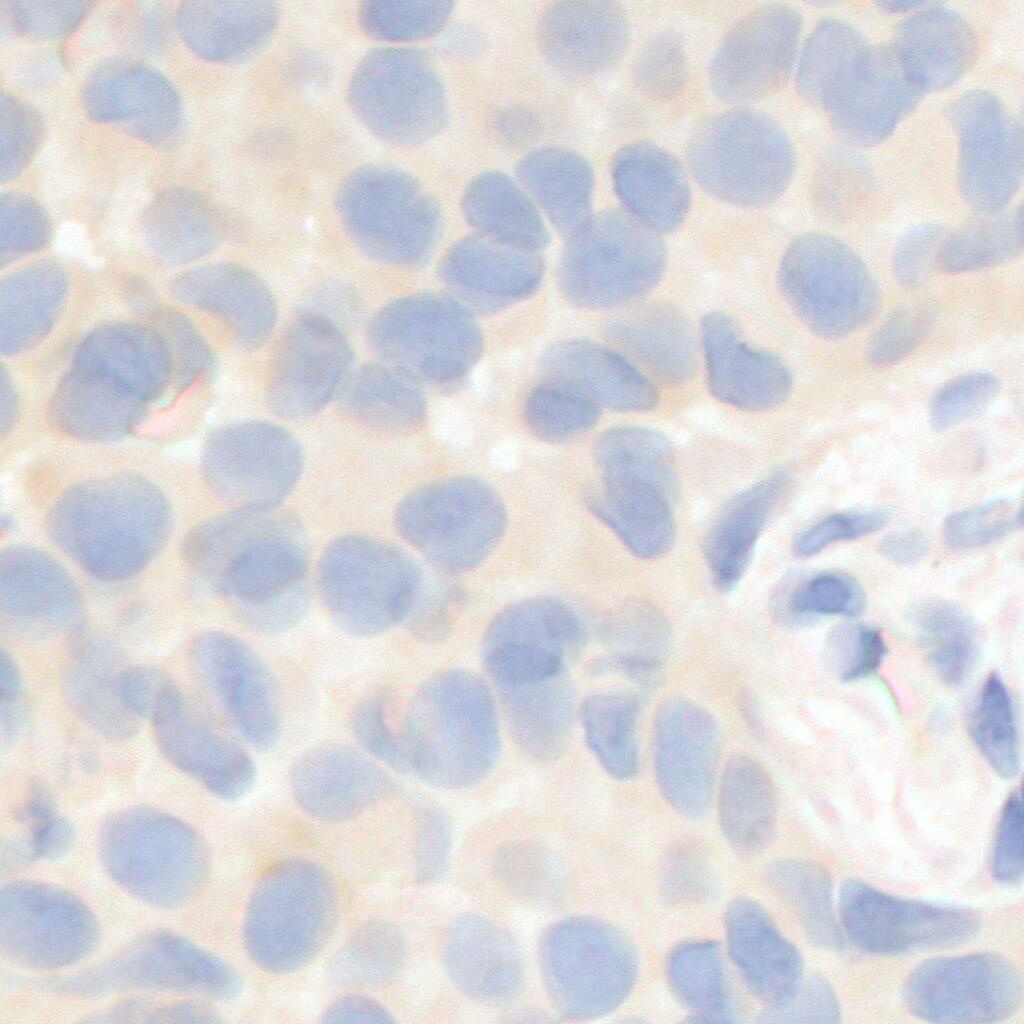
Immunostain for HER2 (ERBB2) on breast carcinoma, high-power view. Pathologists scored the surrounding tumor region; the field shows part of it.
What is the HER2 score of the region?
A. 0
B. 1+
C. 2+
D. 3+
A. 0